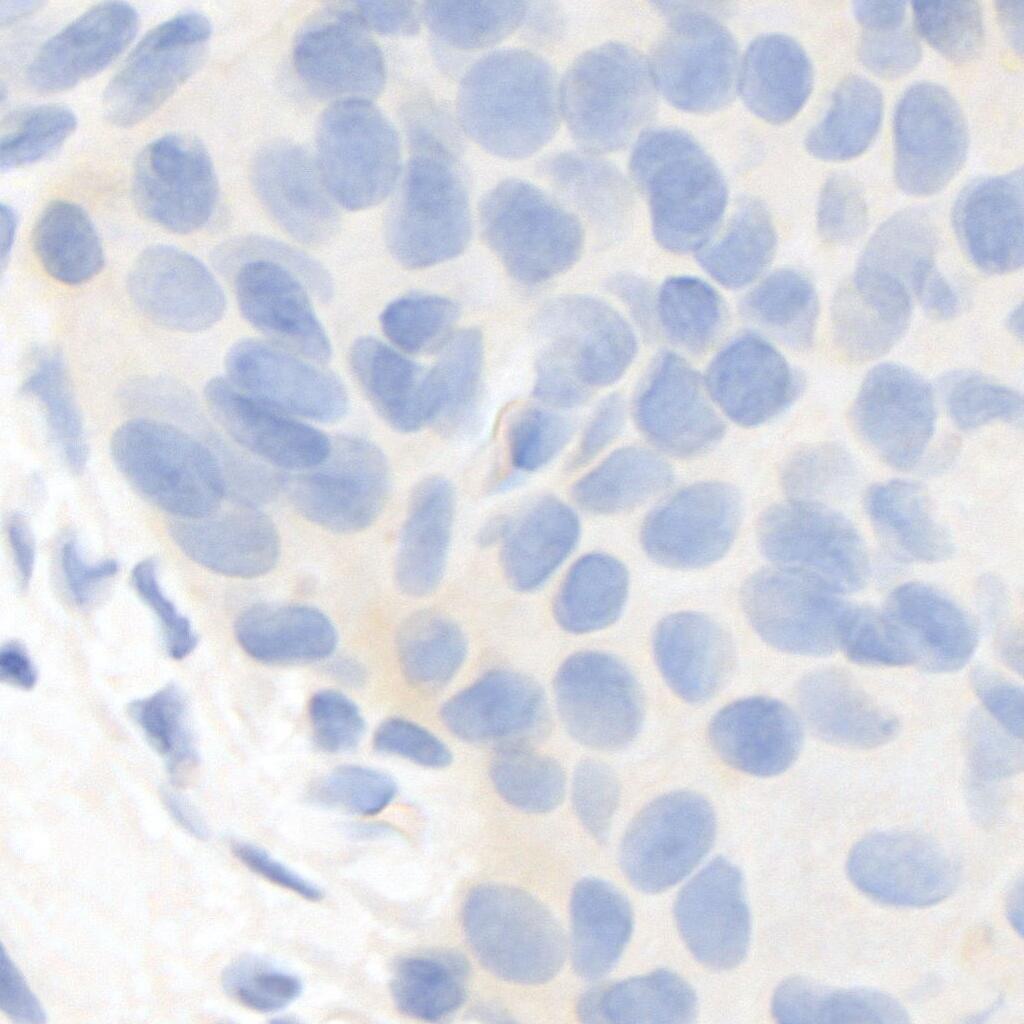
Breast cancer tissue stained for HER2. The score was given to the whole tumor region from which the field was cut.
IHC score of the tumor region: 0
Interpretation: negative